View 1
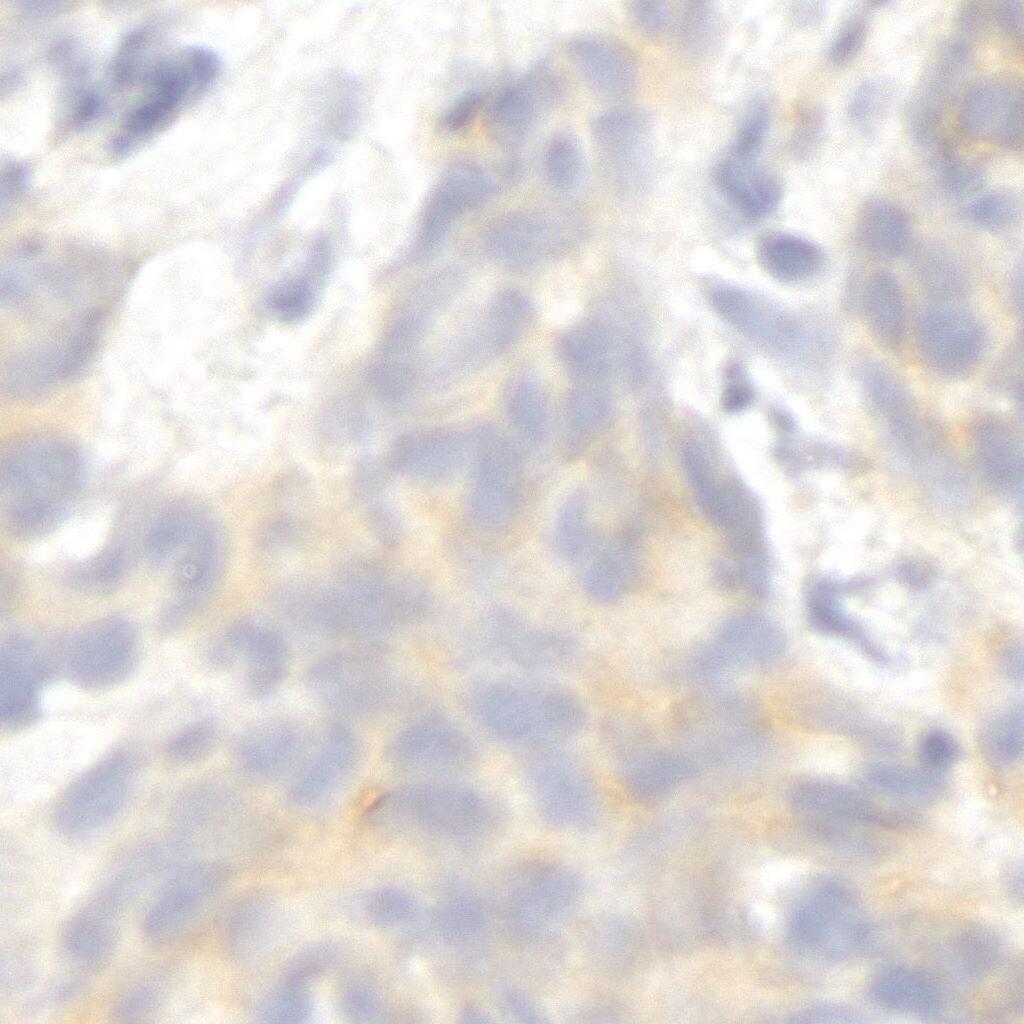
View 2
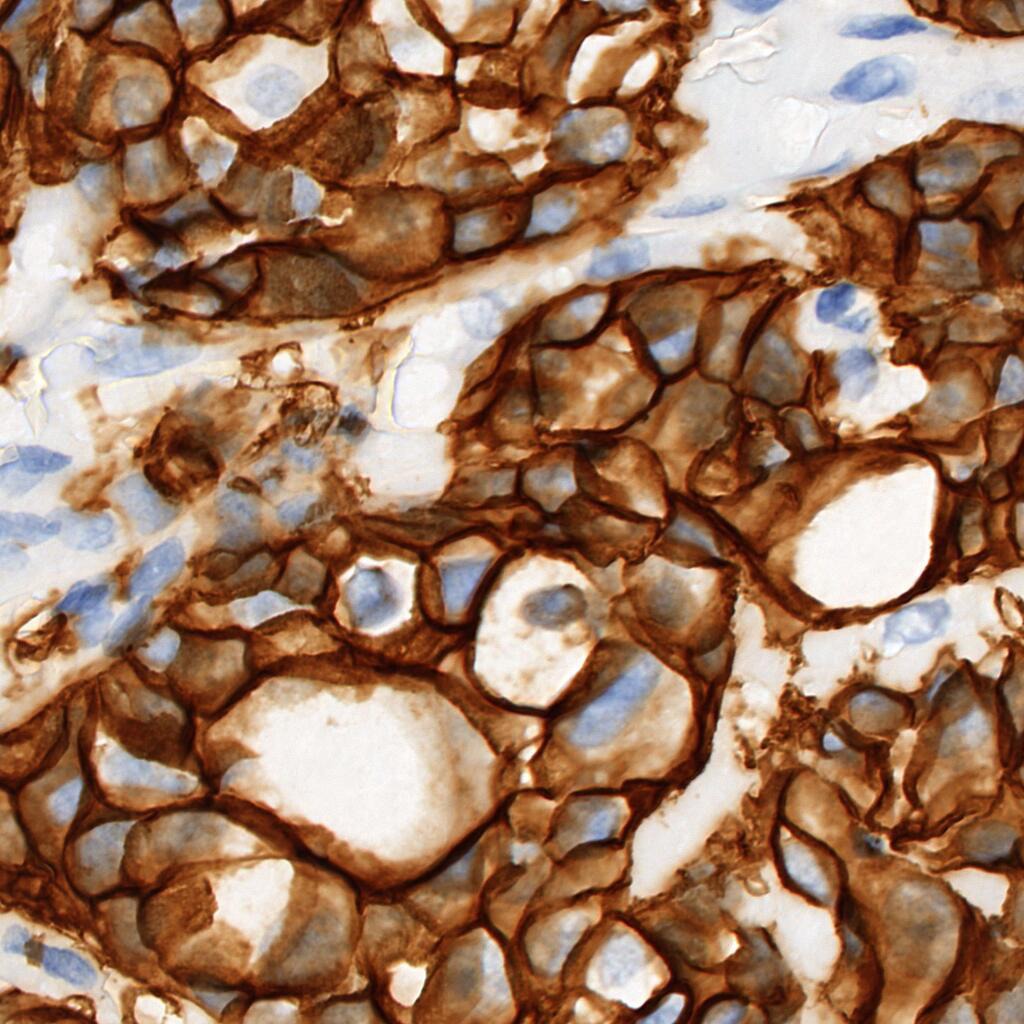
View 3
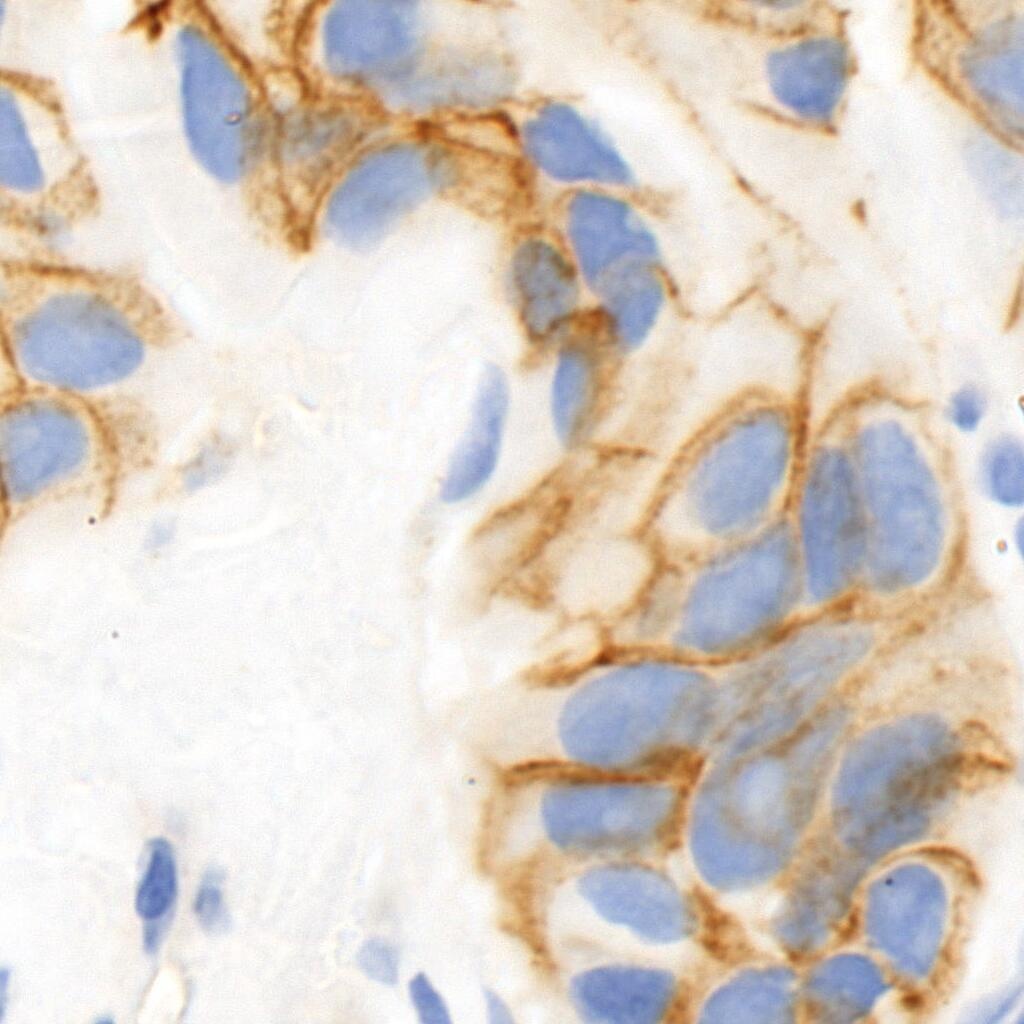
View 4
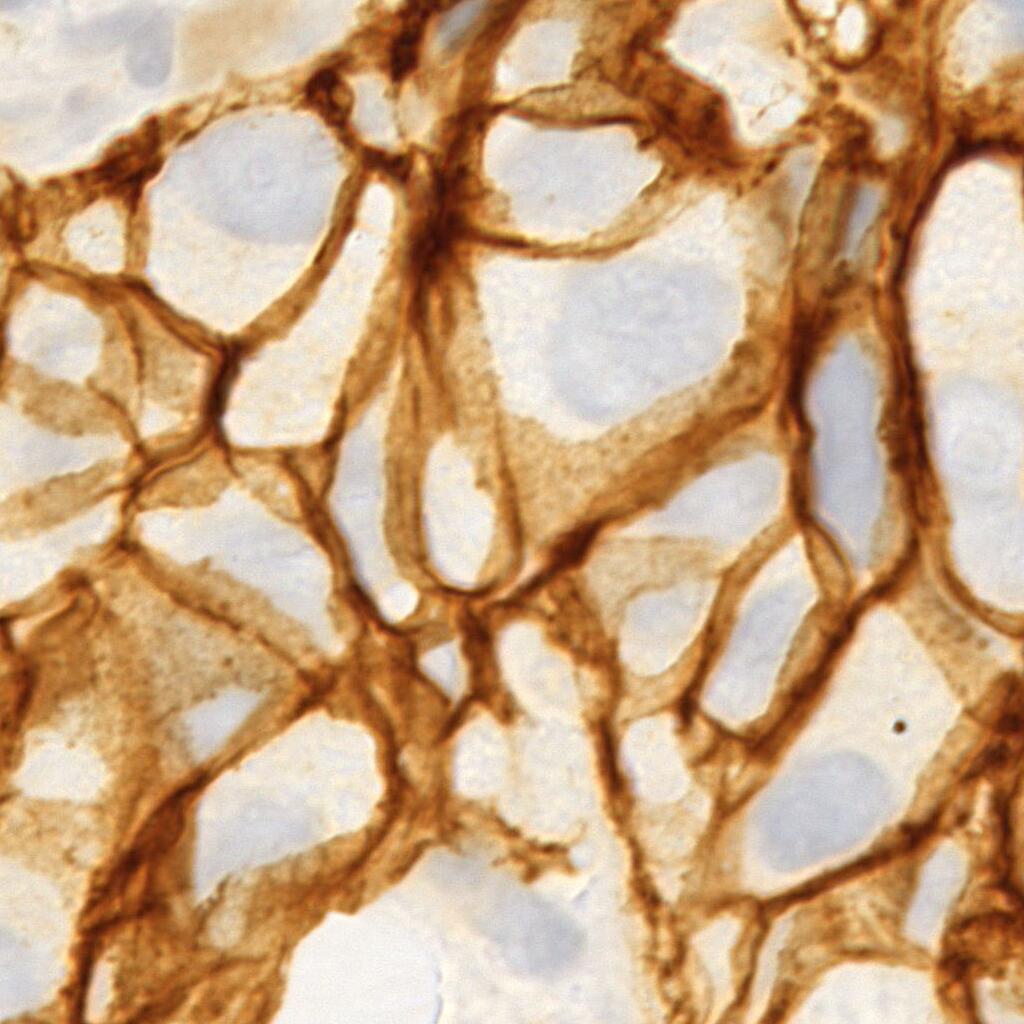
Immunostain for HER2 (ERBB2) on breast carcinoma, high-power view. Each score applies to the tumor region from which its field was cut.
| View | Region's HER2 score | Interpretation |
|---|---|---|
| 1 | 0 | negative |
| 2 | 3+ | positive |
| 3 | 2+ | equivocal |
| 4 | 3+ | positive |